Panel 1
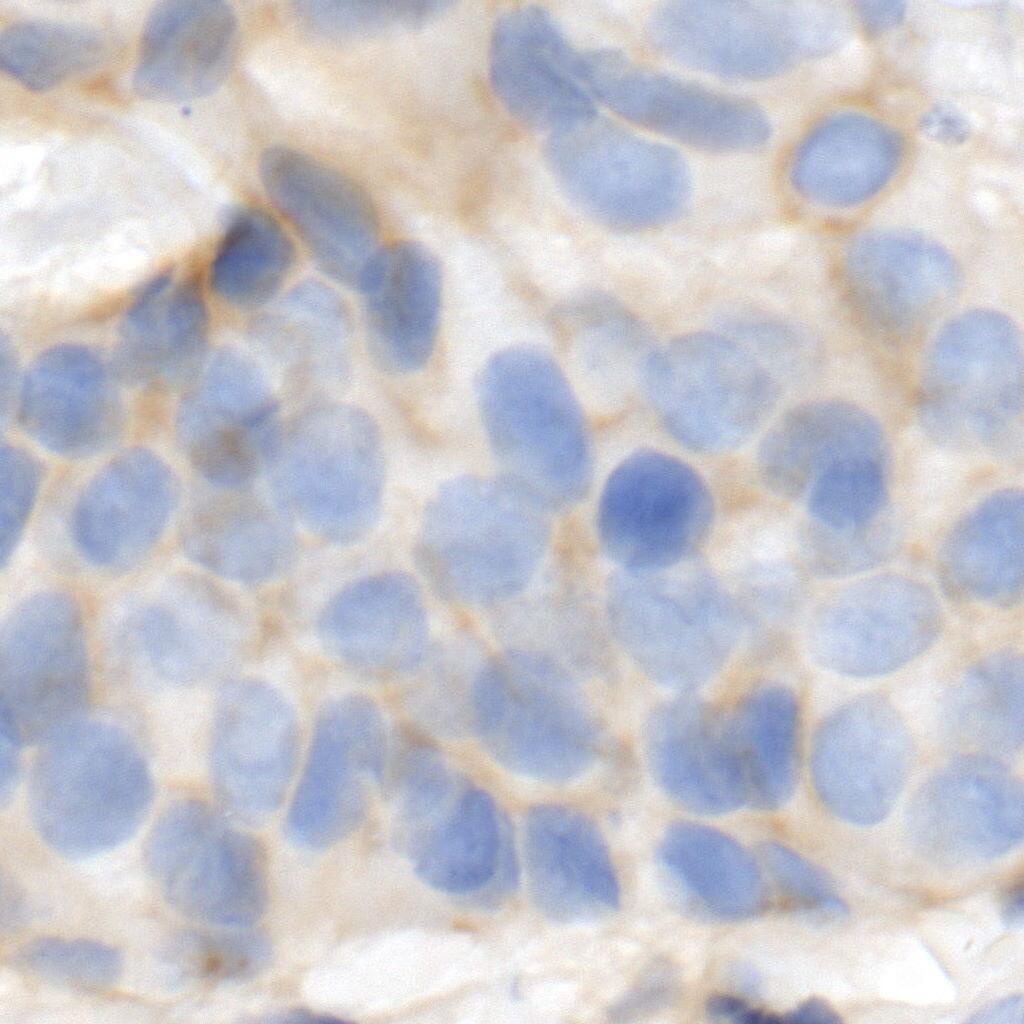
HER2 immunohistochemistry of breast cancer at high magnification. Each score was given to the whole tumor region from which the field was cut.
HER2 score of the region: 1+
Interpretation: negative
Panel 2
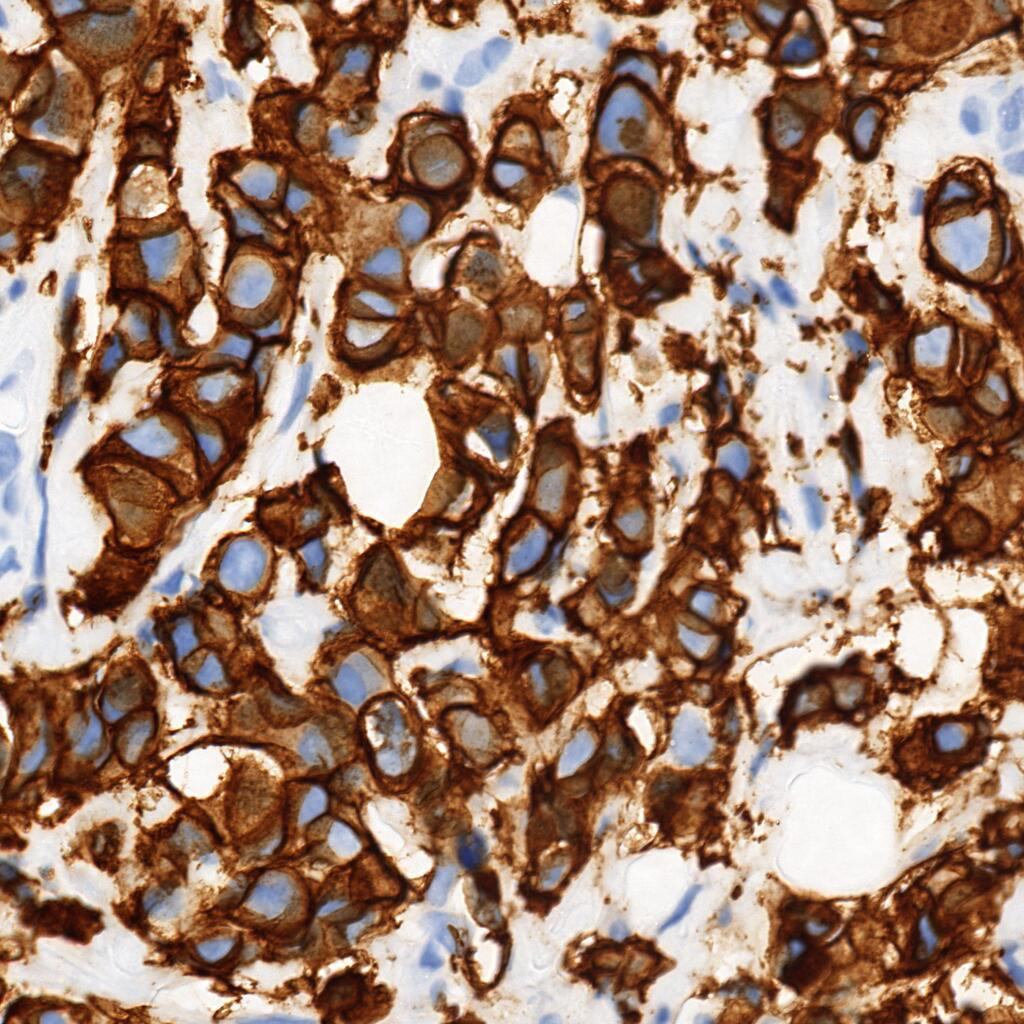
HER2 score of the region: 3+
Interpretation: positive
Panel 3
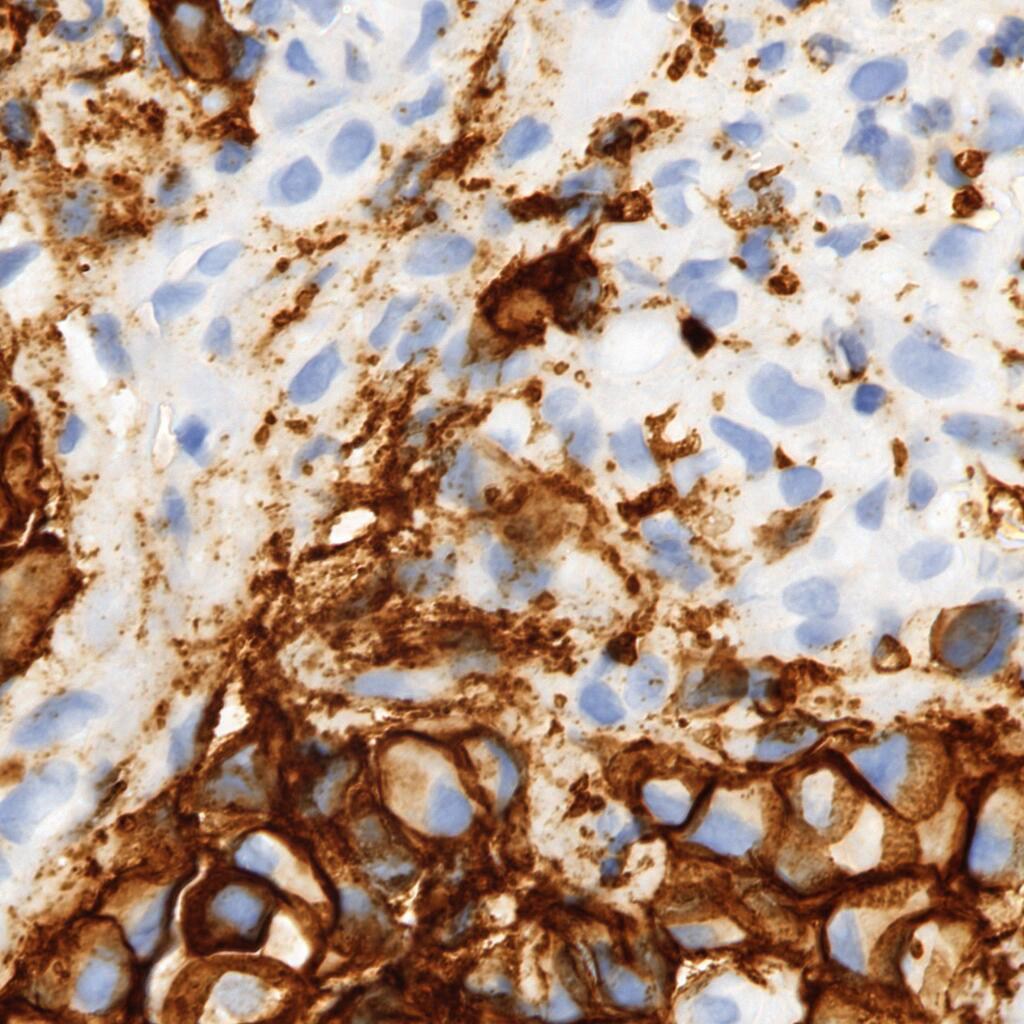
Region's HER2 IHC score: 3+
Interpretation: positive
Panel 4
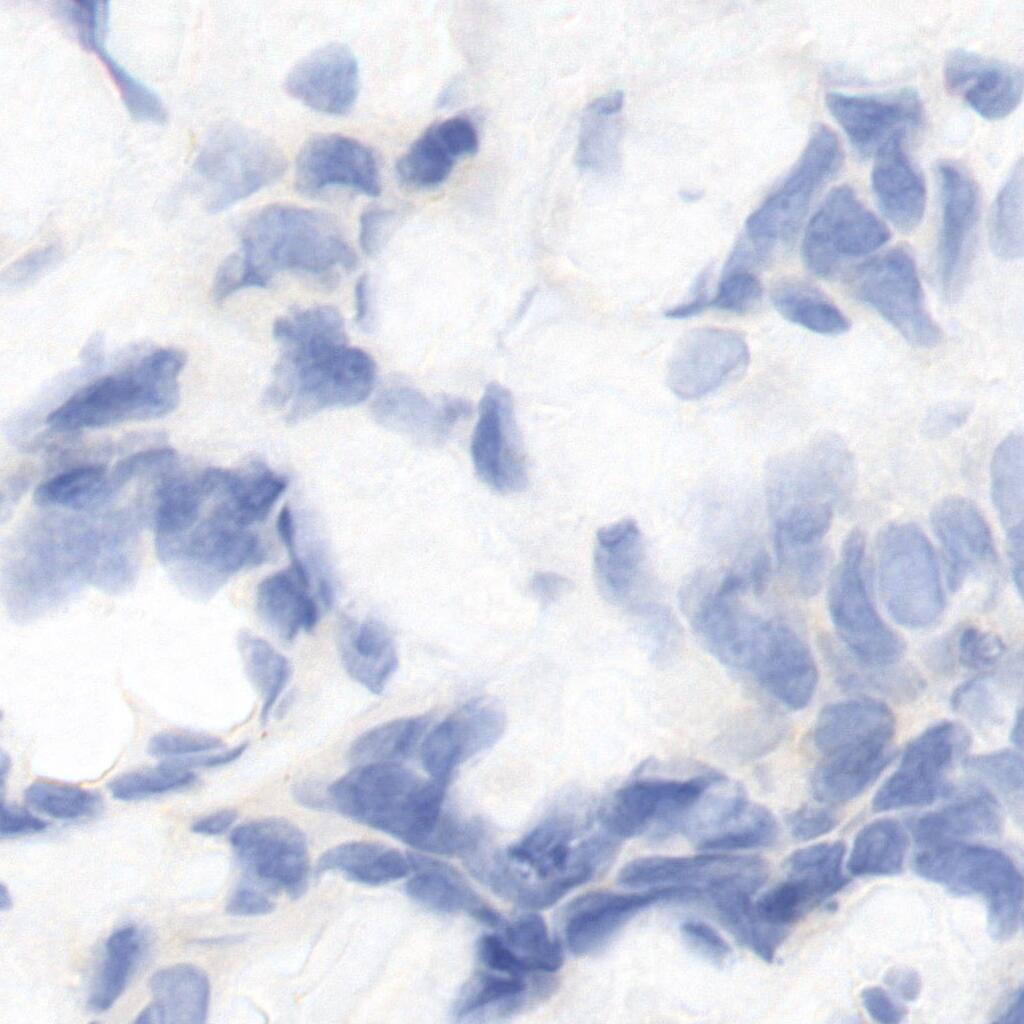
Region's HER2 IHC score: 0
Interpretation: negative